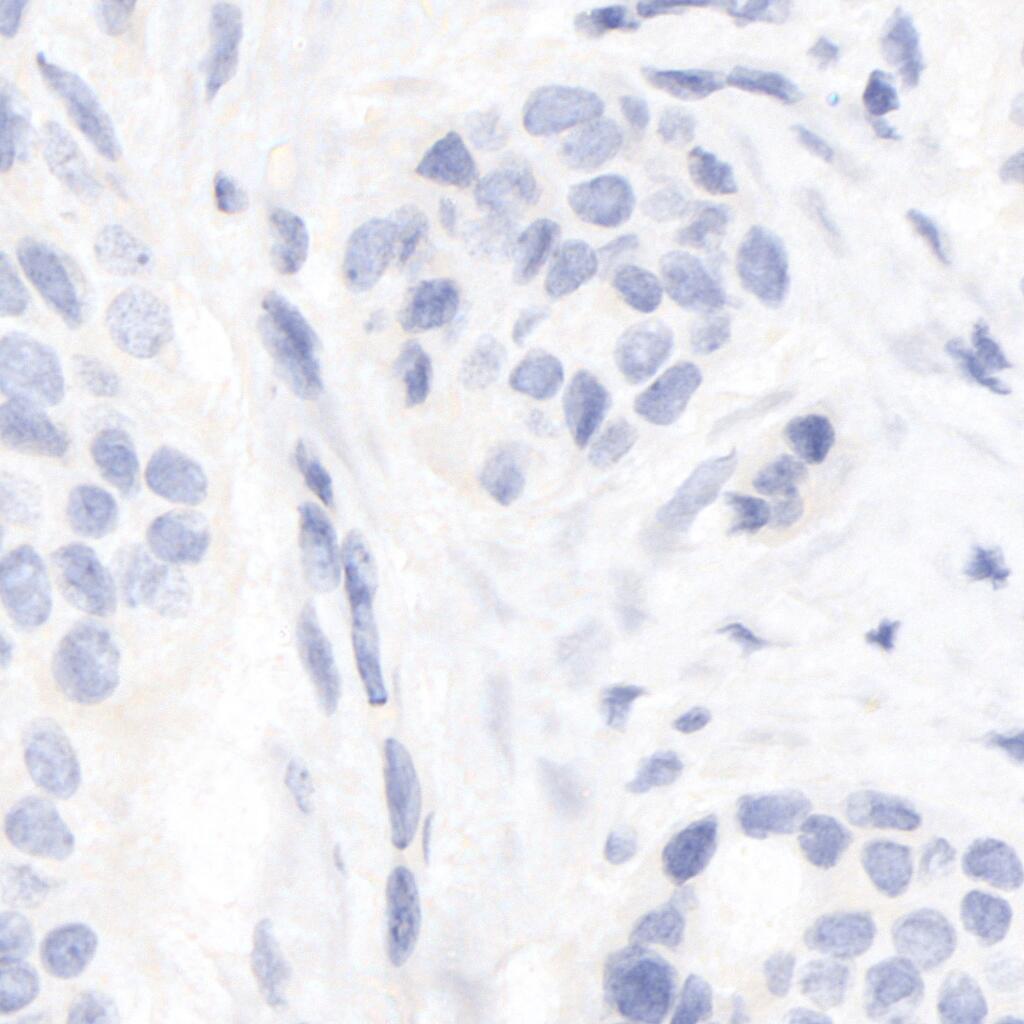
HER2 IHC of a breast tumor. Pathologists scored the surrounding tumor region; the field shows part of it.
Region's HER2 IHC score: 0, negative.